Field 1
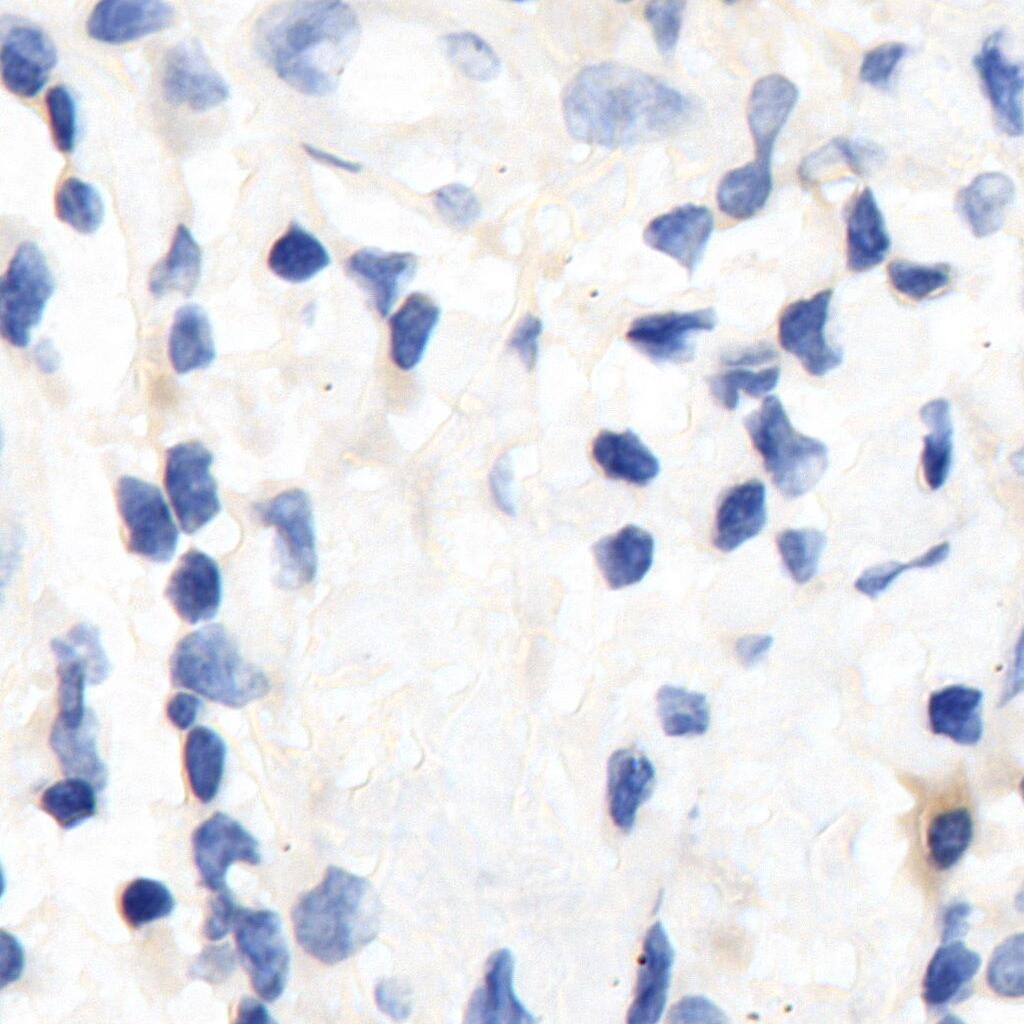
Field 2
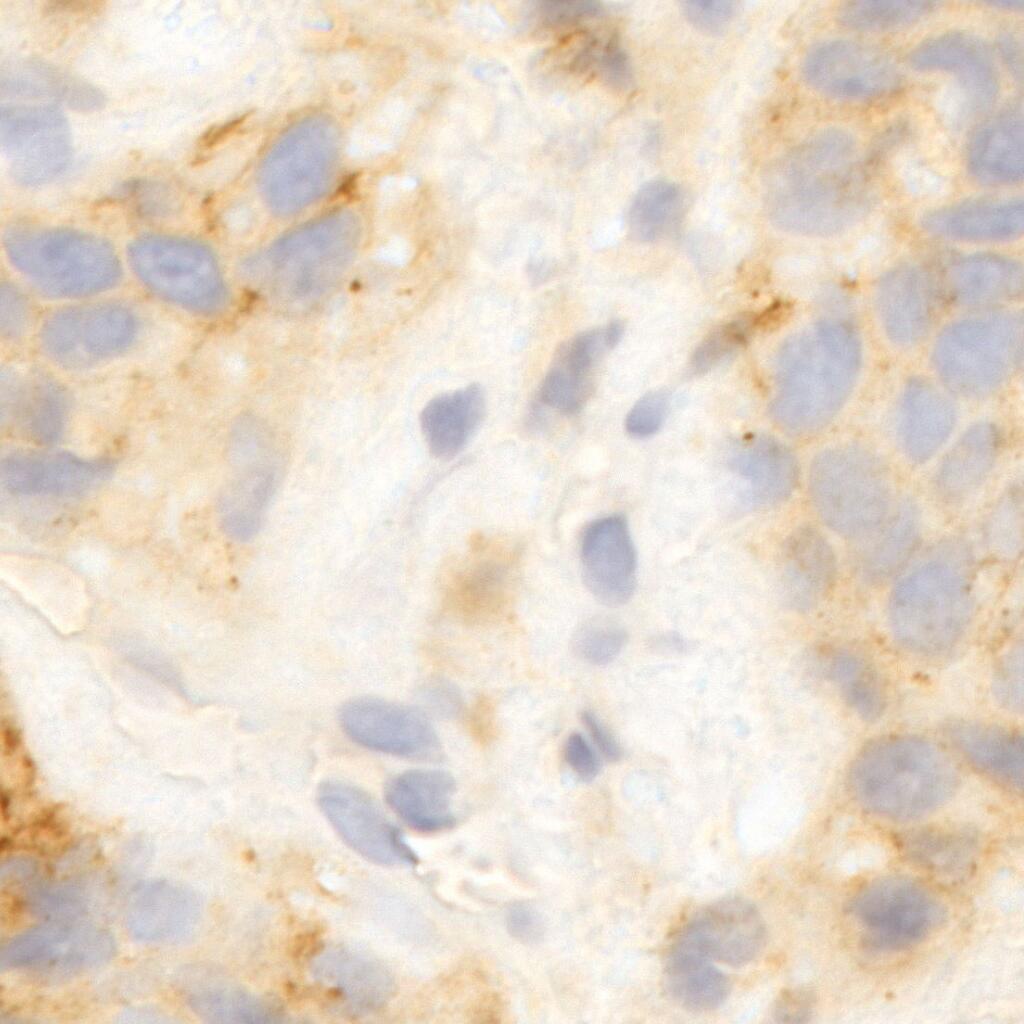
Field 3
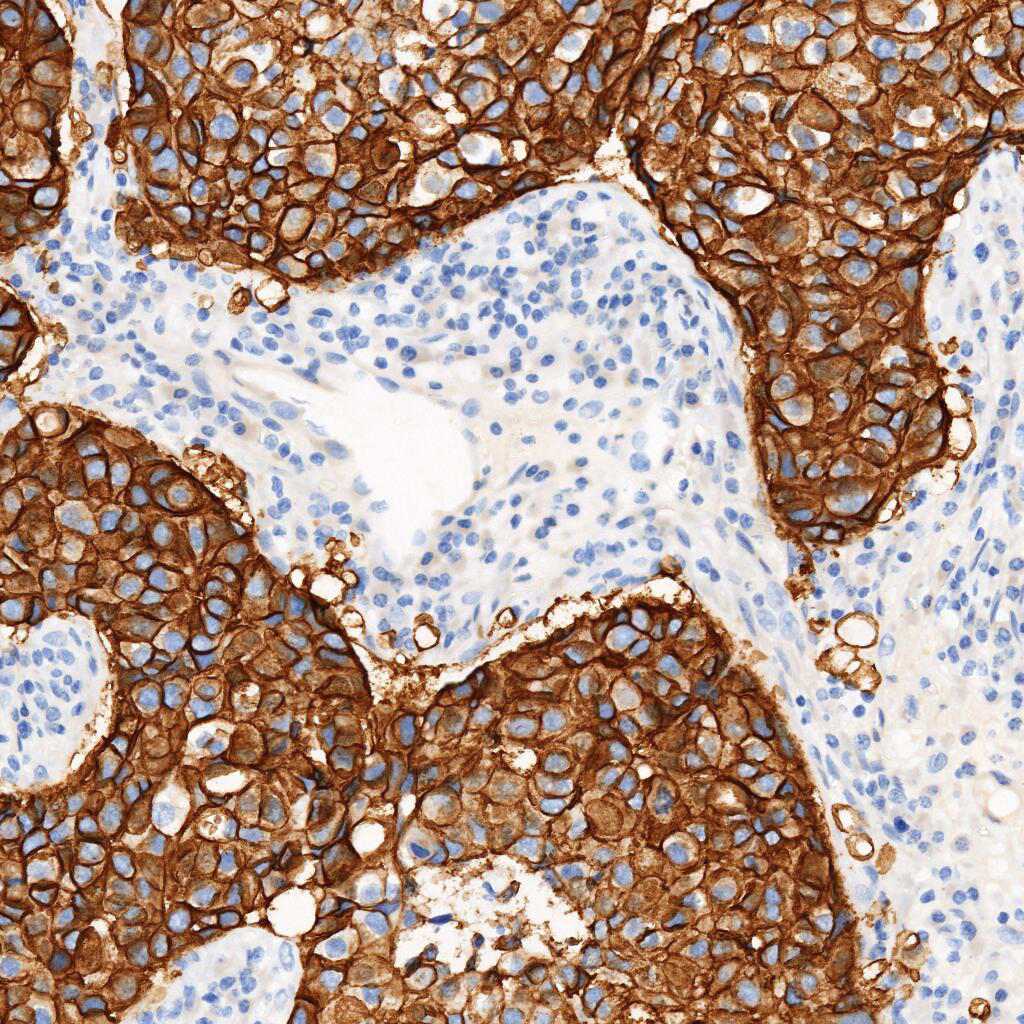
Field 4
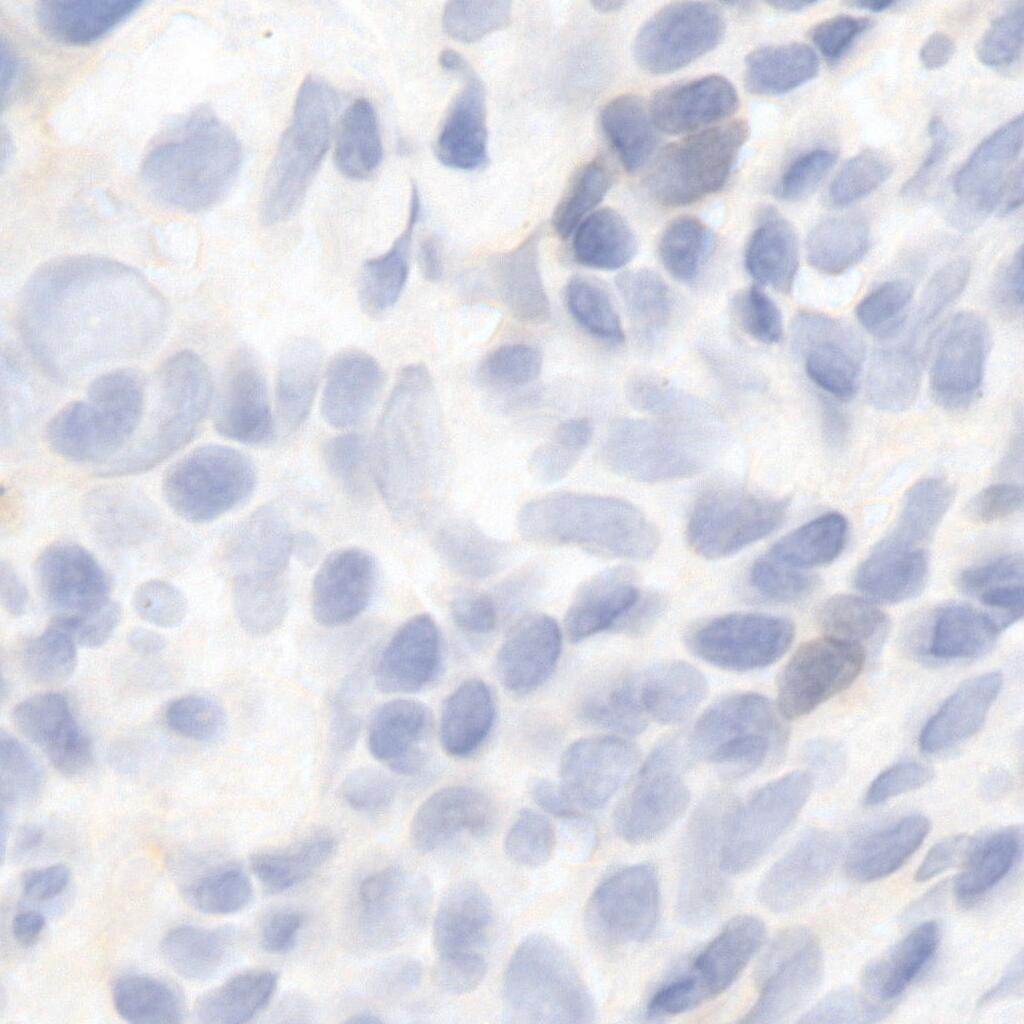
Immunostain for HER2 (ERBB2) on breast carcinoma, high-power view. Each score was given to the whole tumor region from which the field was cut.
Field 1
Region's HER2 IHC score: 0 (negative).
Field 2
The region scores 1+, a score defined as faint or weak, incomplete membrane staining. The result is negative.
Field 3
The region scores 3+, a score defined as strong, complete circumferential membrane staining in more than 10% of tumor cells. The result is positive.
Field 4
Region's HER2 IHC score: 0, negative.